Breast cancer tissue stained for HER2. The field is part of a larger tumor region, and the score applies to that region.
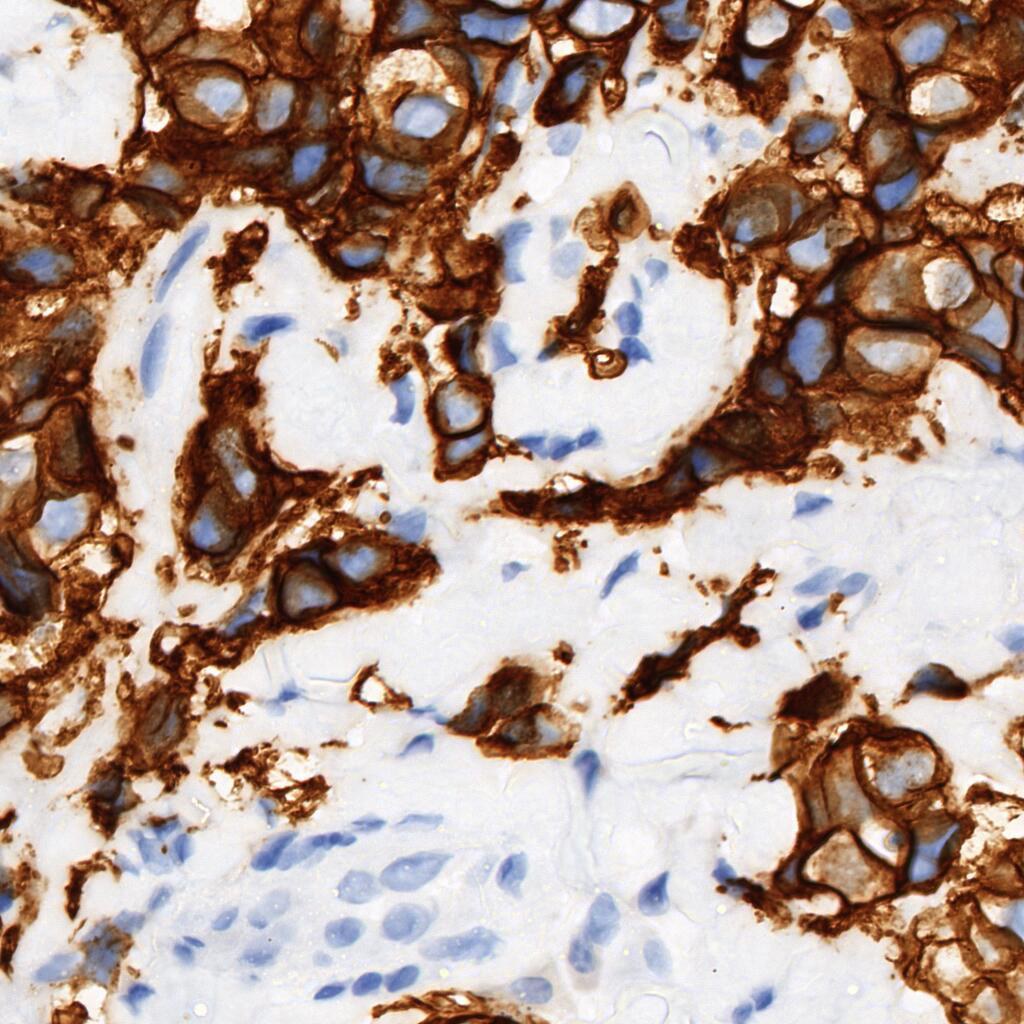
{"region_her2_ihc_score": "3+", "interpretation": "positive"}